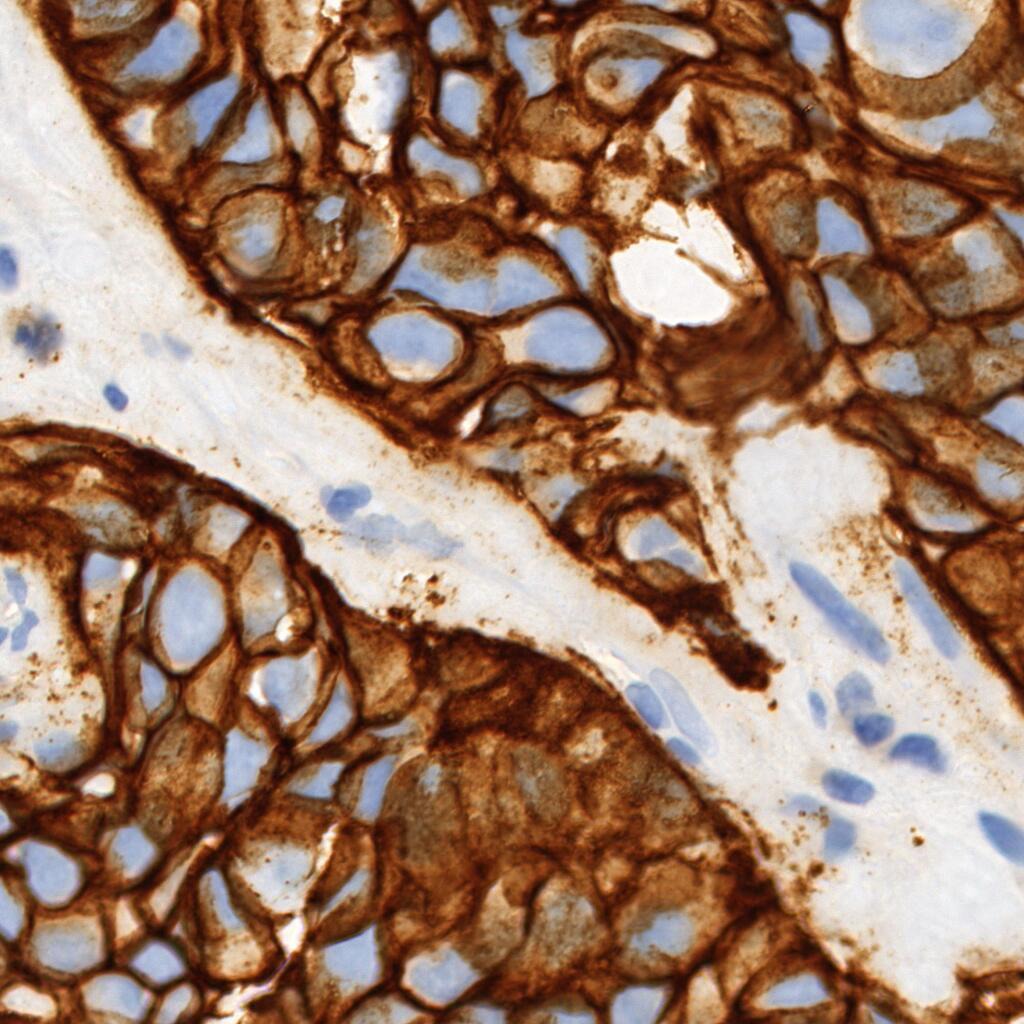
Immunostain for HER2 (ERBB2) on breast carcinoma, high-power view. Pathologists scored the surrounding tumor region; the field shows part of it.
IHC score of the tumor region: 3+
Interpretation: positive